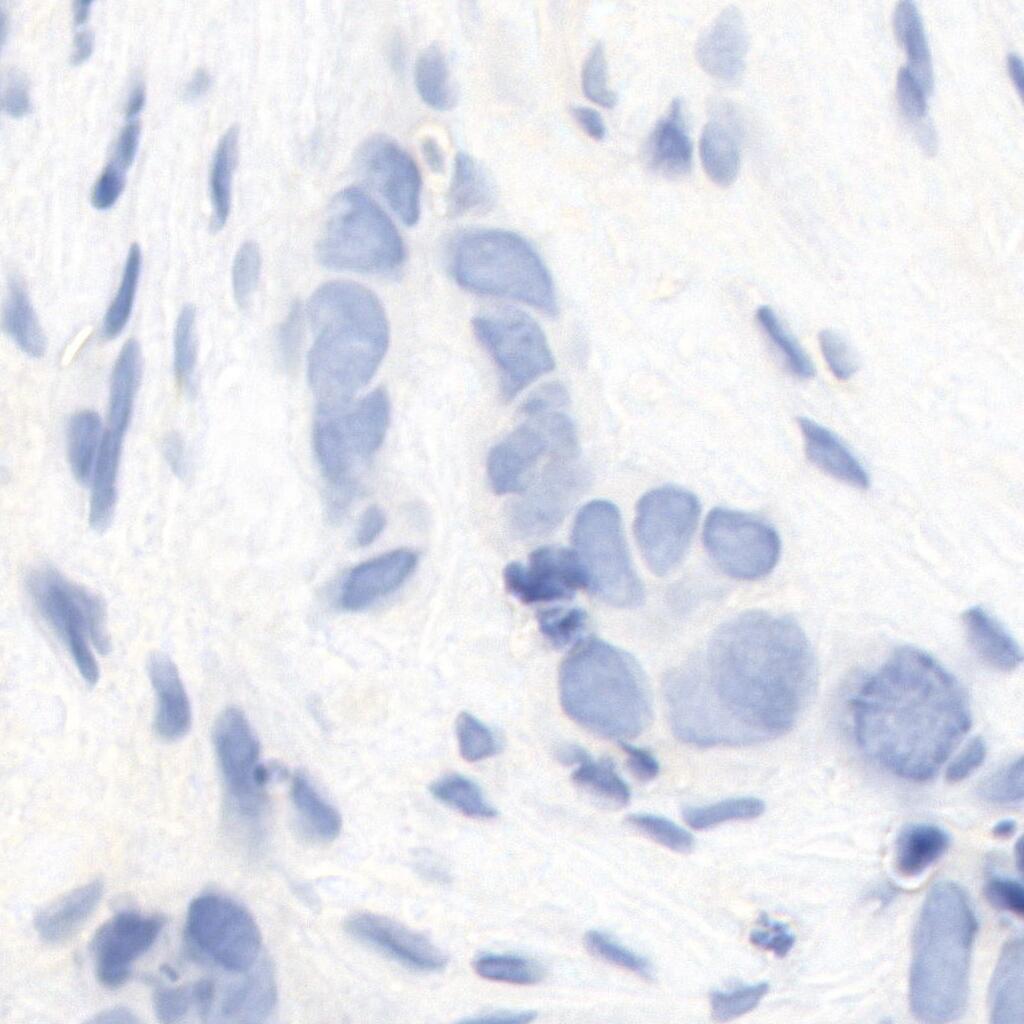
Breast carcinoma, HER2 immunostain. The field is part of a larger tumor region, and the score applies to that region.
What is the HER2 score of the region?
Region's HER2 IHC score: 0 (negative).